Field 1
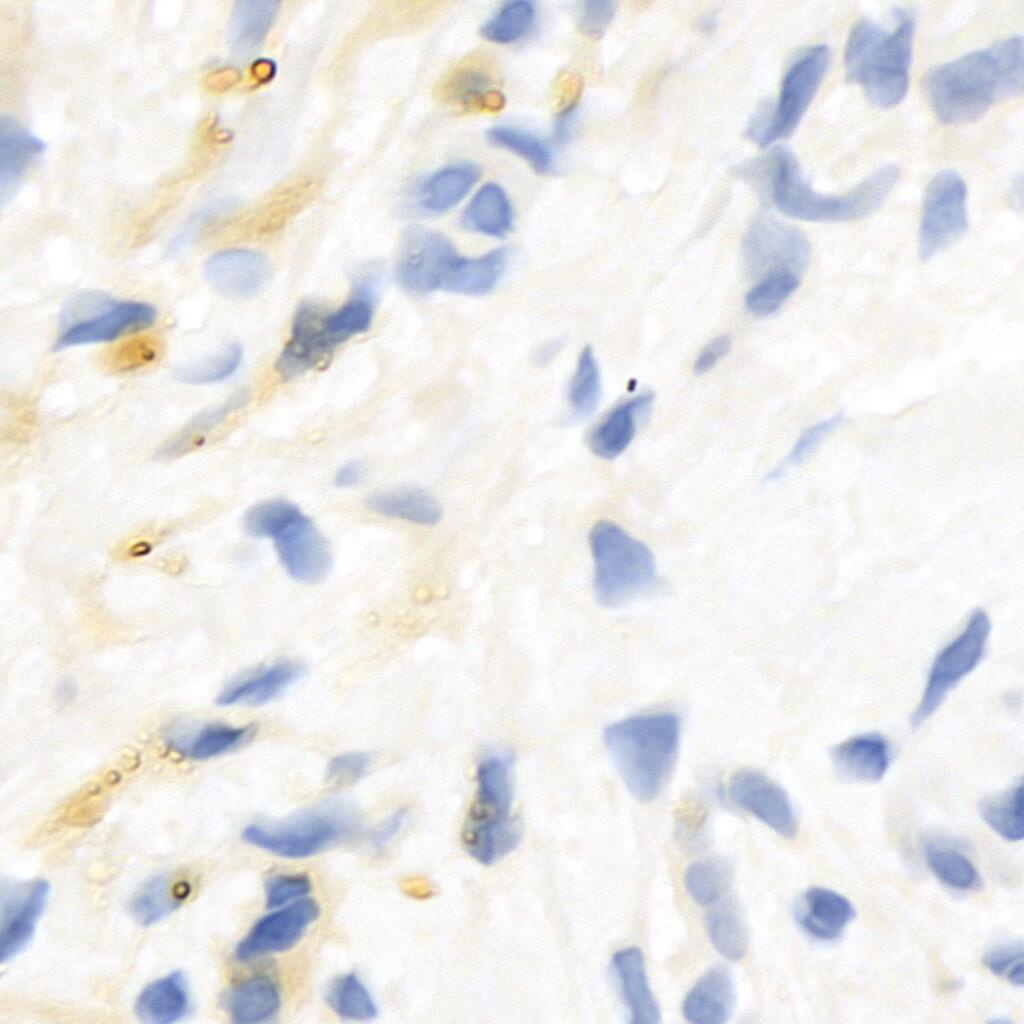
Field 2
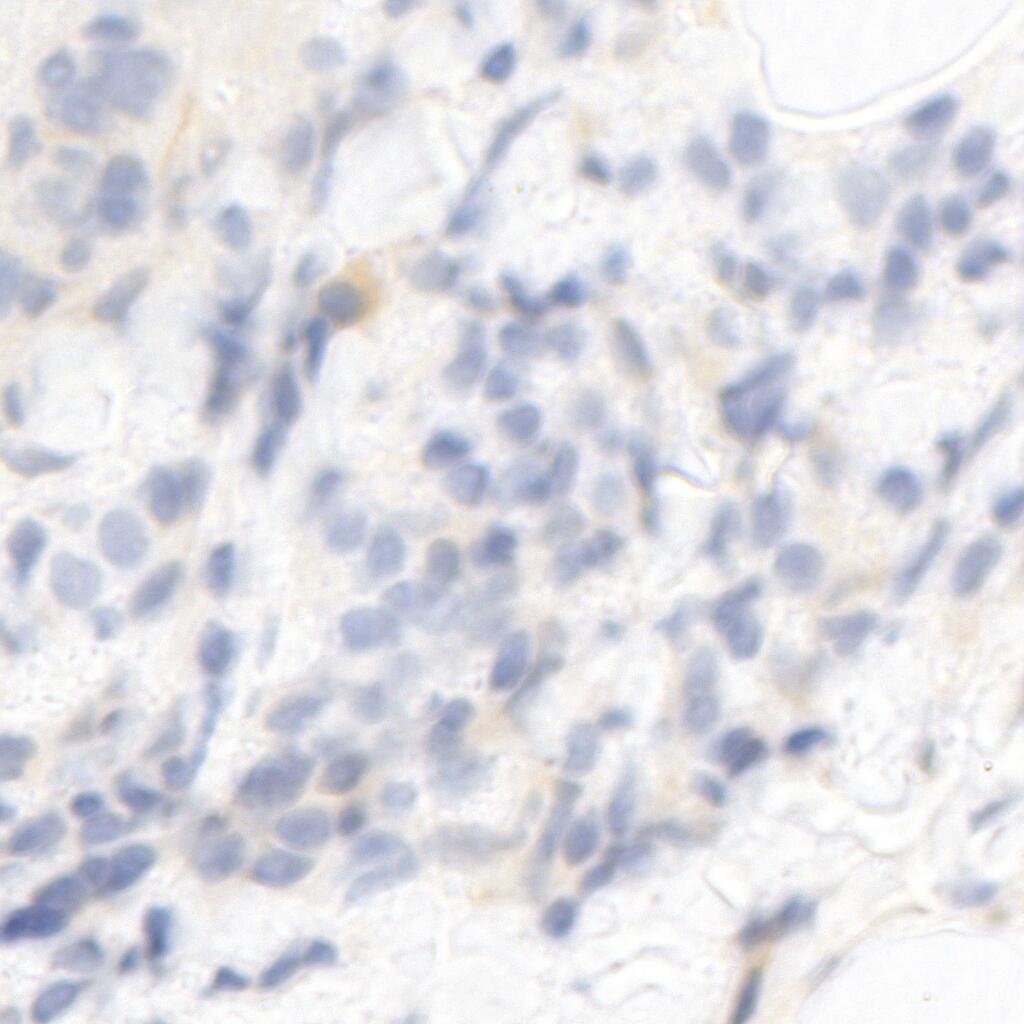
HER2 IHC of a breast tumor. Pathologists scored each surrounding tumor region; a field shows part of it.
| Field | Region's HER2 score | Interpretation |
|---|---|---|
| 1 | 0 | negative |
| 2 | 0 | negative |